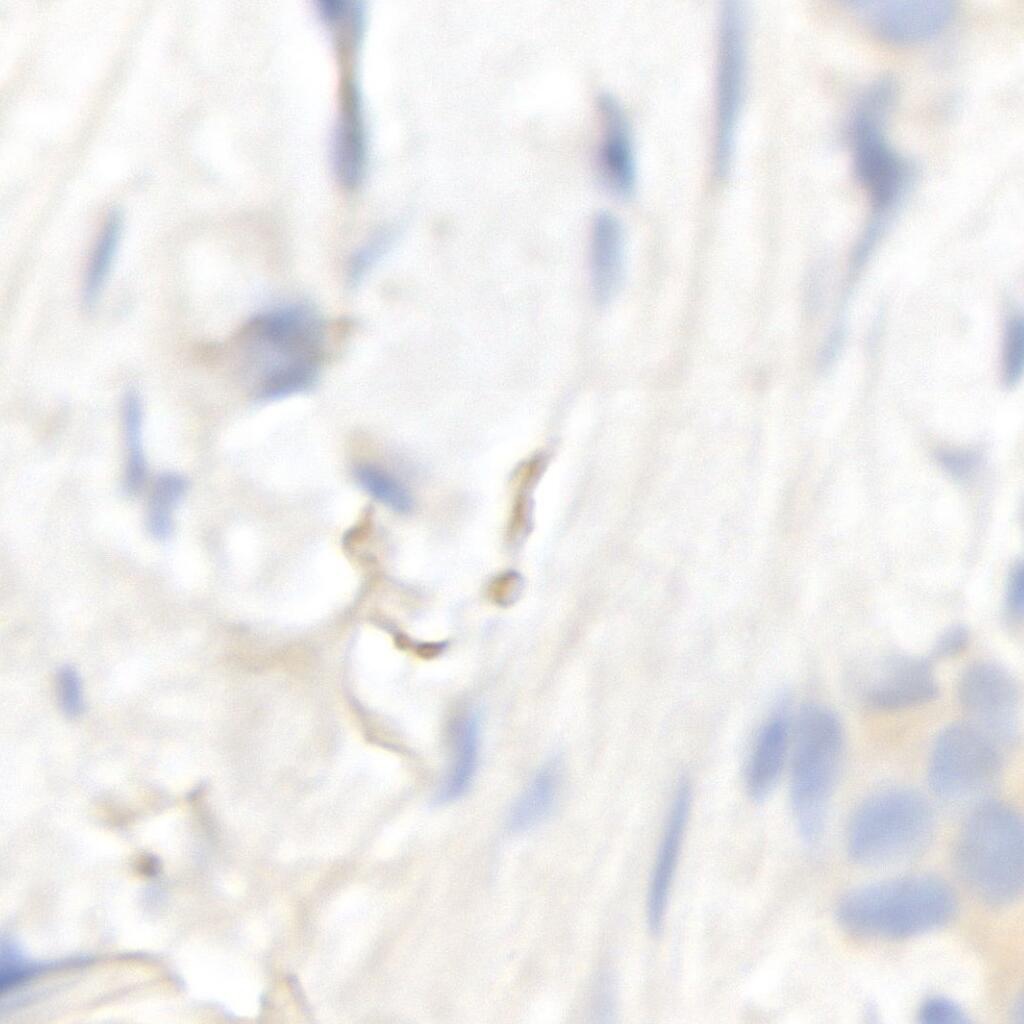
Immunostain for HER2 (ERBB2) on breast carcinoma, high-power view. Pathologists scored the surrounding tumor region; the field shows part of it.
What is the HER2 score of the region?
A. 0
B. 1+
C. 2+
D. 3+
A. 0